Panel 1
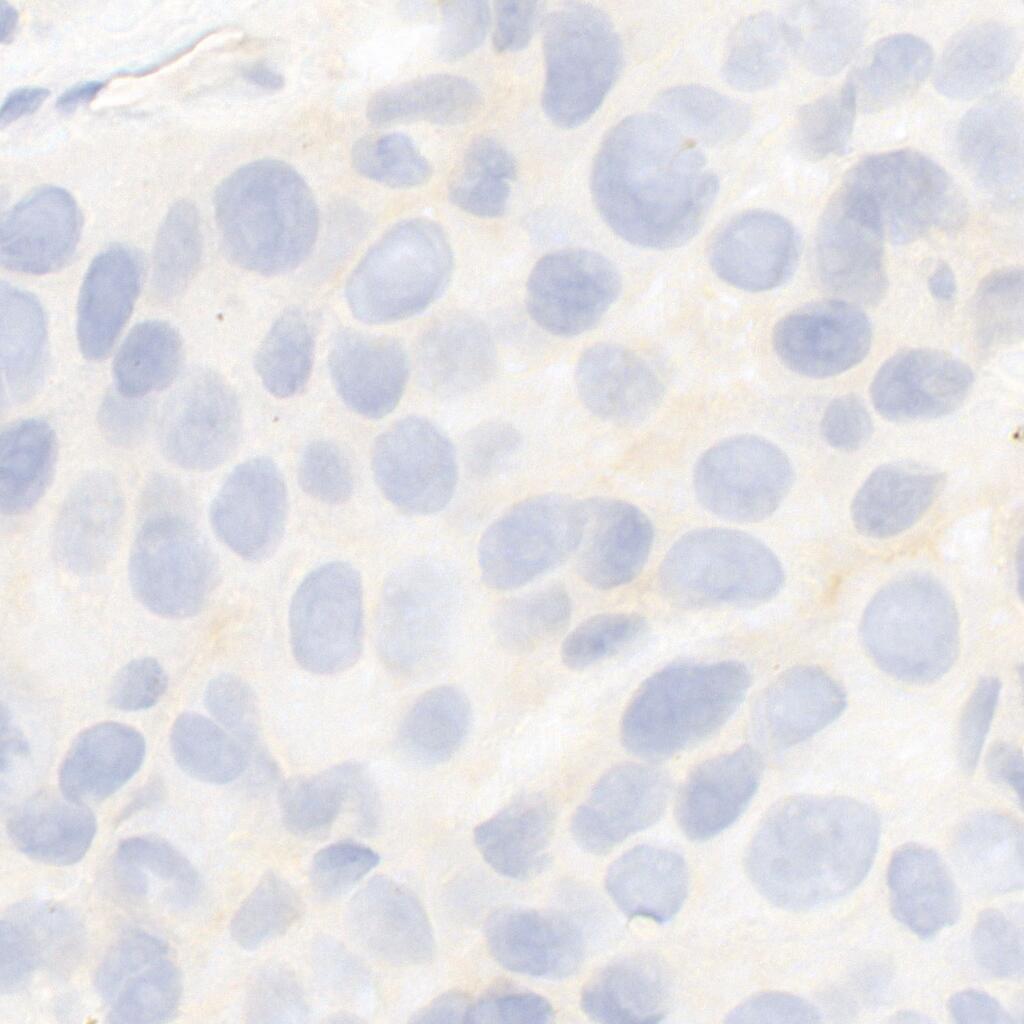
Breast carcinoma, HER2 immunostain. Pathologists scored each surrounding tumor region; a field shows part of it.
Region's HER2 IHC score: 0 (negative). One field does not decide a patient's score, which is read over all tumor cells in the specimen.
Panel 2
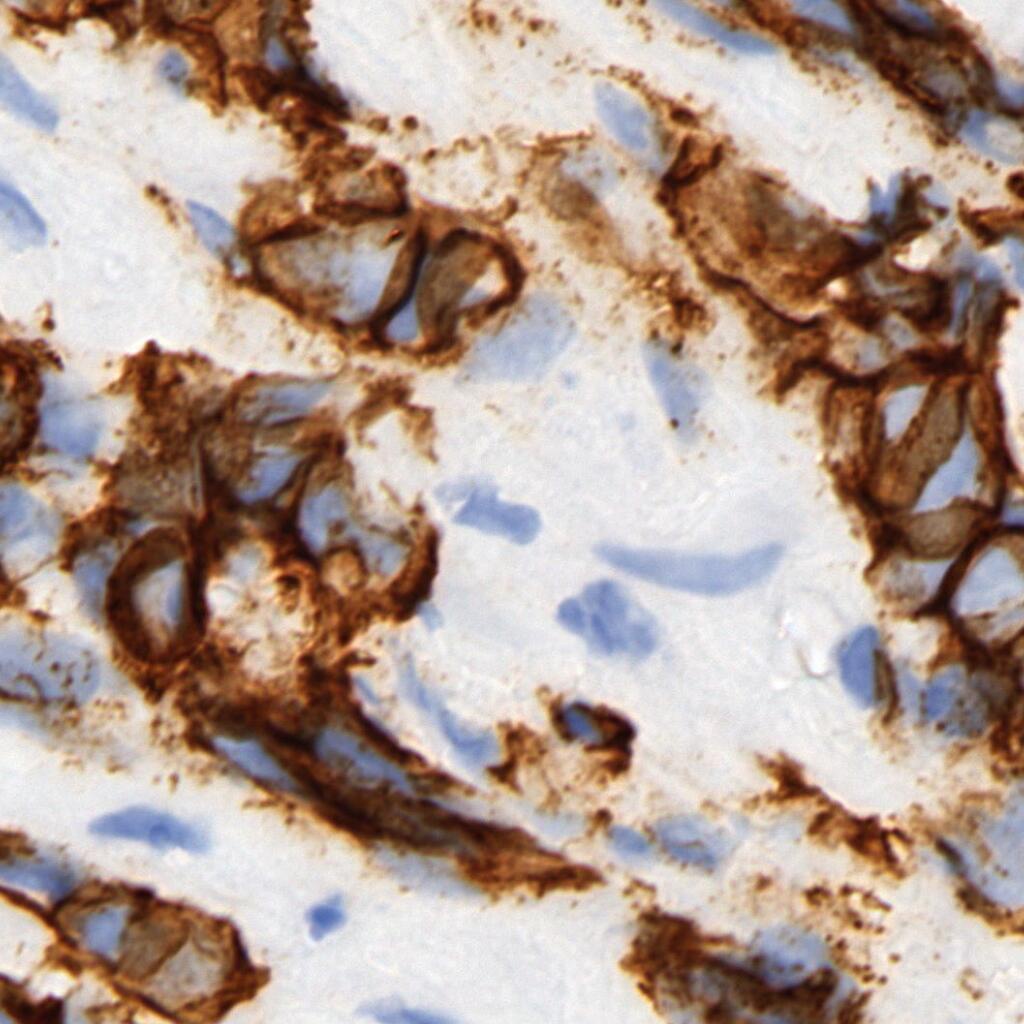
The region scores 3+, a score defined as intense, complete circumferential membrane staining in over 10% of tumor cells. The result is positive.
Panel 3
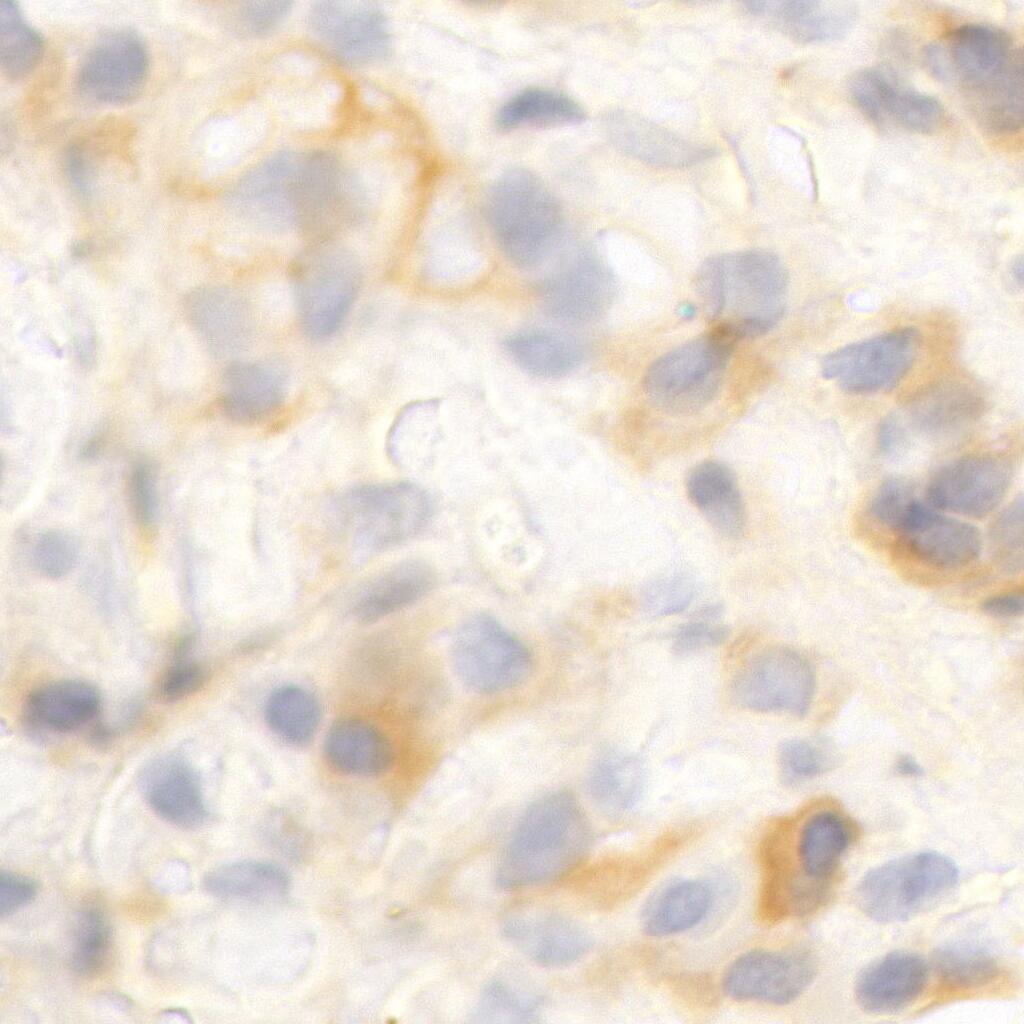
The region is negative for HER2 by immunohistochemistry (score 1+).